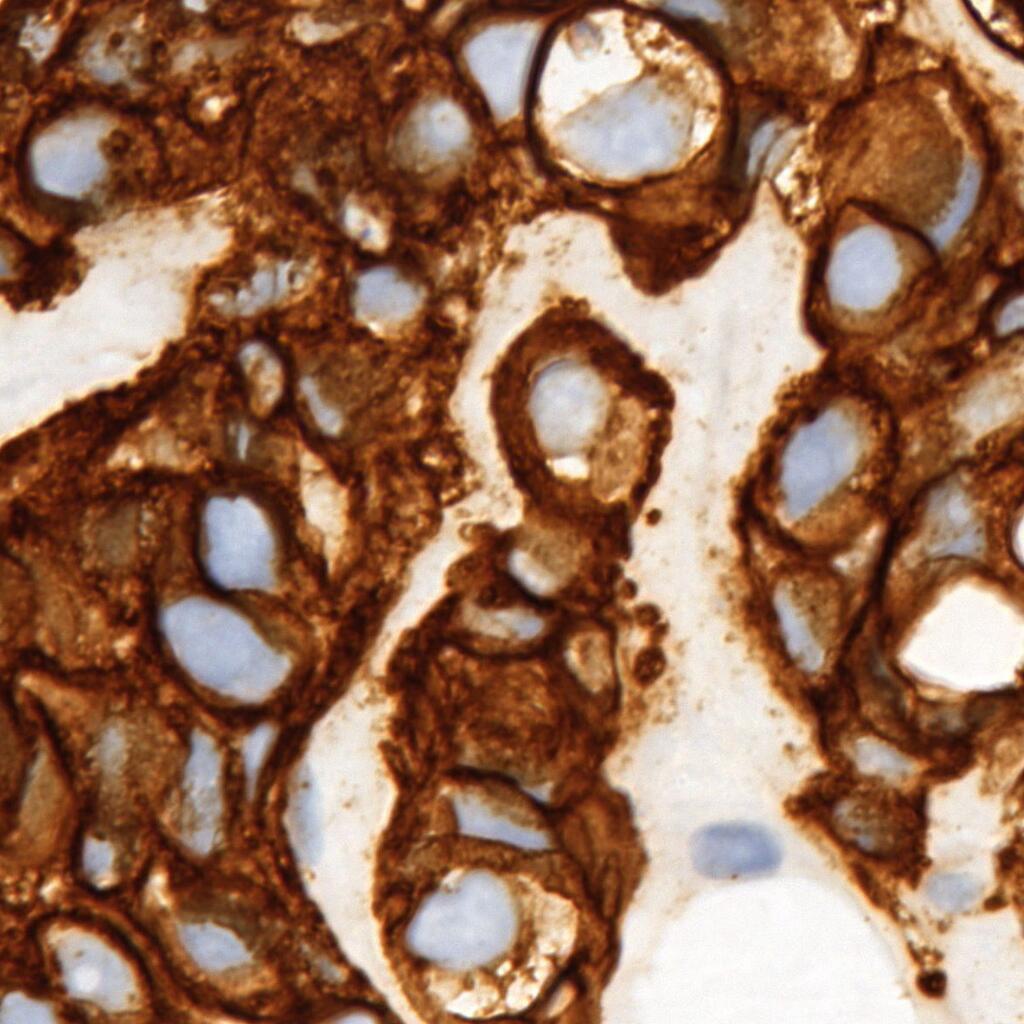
Immunostain for HER2 (ERBB2) on breast carcinoma, high-power view.
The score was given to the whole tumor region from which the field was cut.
The region is positive for HER2 by immunohistochemistry (score 3+).